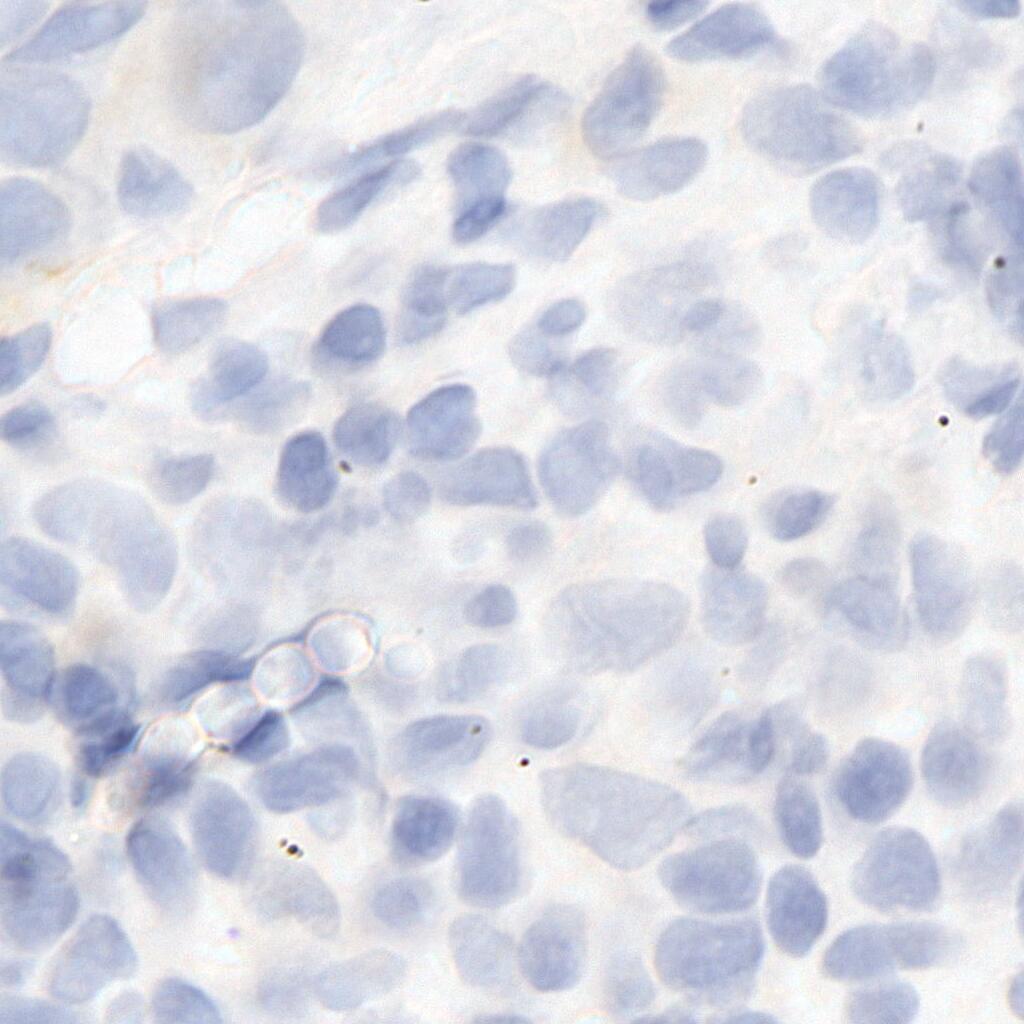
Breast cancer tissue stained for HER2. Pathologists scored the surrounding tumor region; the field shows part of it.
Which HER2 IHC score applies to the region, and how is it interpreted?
Region's HER2 IHC score: 0 (negative).